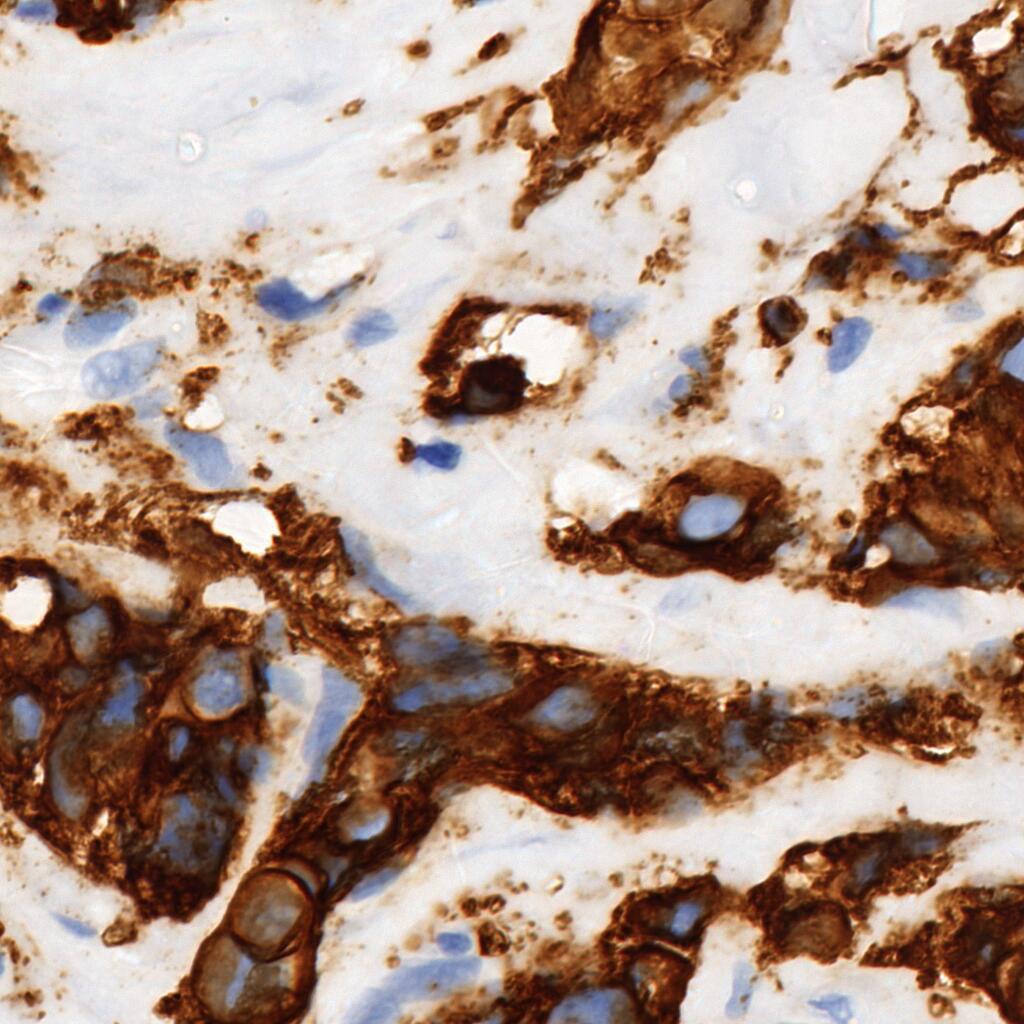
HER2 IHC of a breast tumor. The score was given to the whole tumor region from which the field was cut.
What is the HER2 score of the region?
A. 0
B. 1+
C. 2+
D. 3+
D. 3+